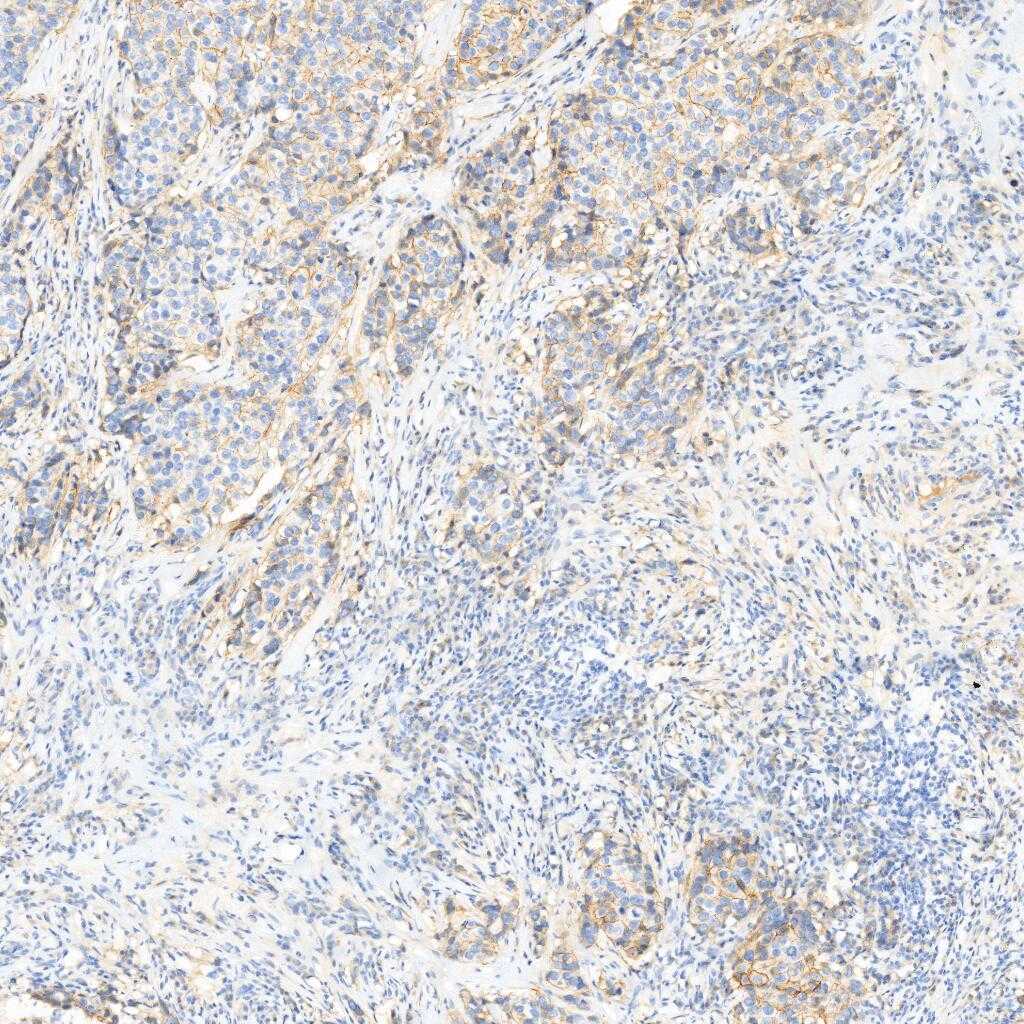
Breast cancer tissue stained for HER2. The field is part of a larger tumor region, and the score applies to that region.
HER2 score of the region: 2+ (equivocal).